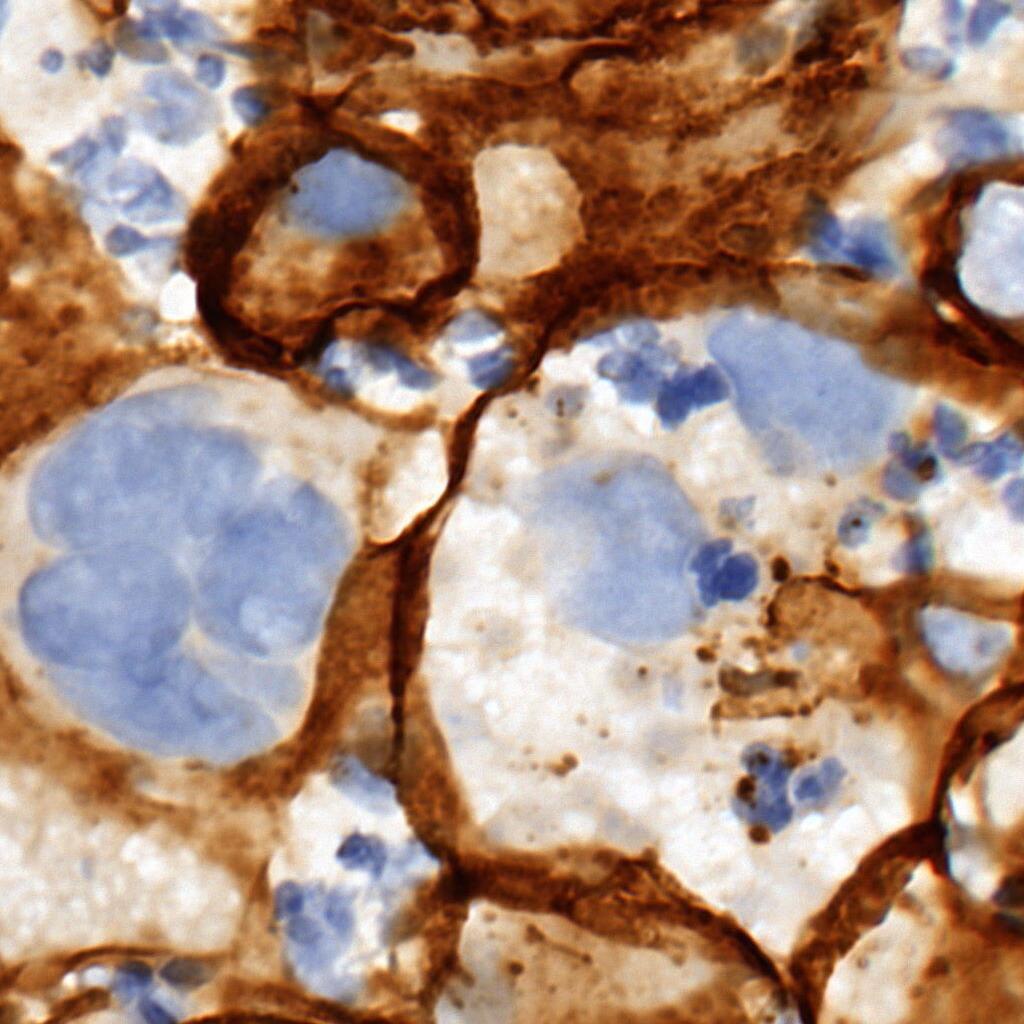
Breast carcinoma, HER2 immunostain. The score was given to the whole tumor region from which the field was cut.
IHC score of the tumor region: 3+, positive. This score means strong, complete circumferential membrane staining in more than 10% of tumor cells.